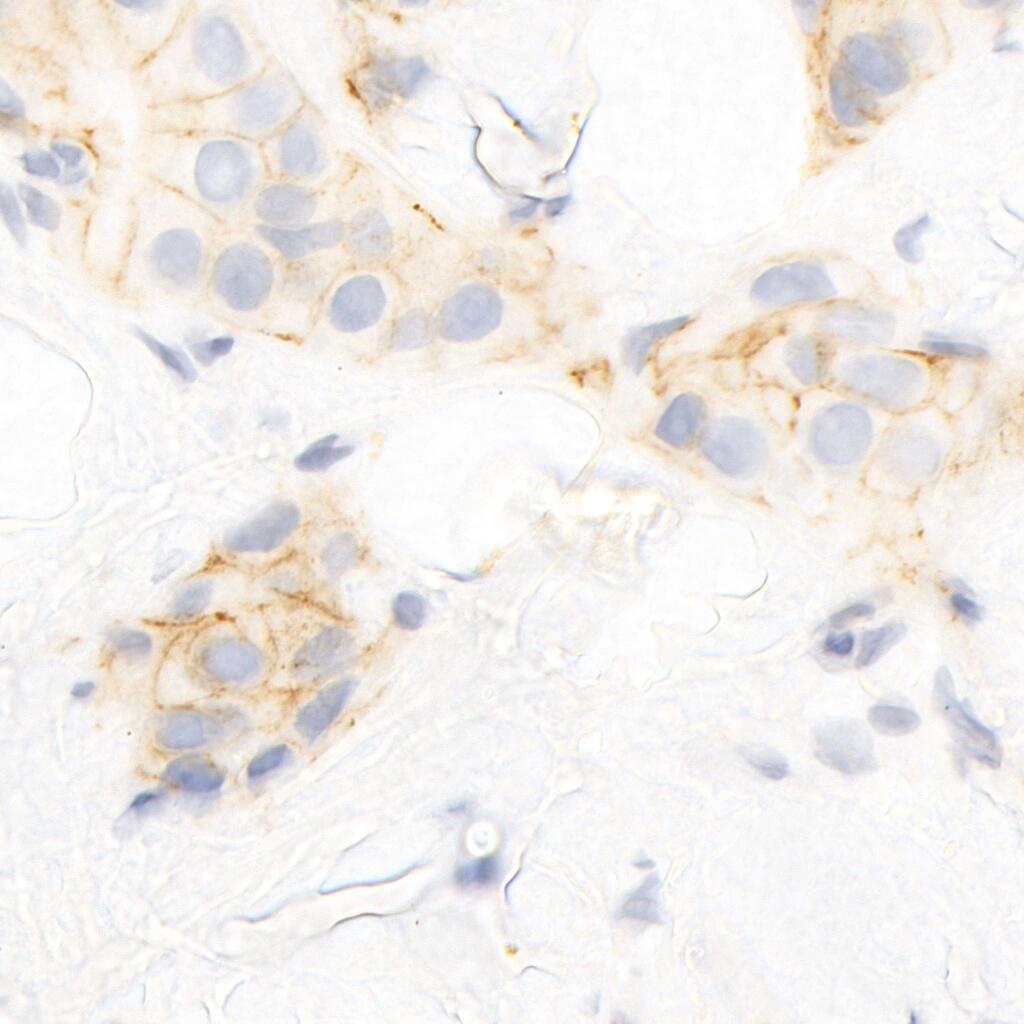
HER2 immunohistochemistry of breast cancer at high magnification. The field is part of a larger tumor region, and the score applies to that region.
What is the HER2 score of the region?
HER2 score of the region: 1+ (negative). A patient's HER2 score is read over the whole tumor, not one field.